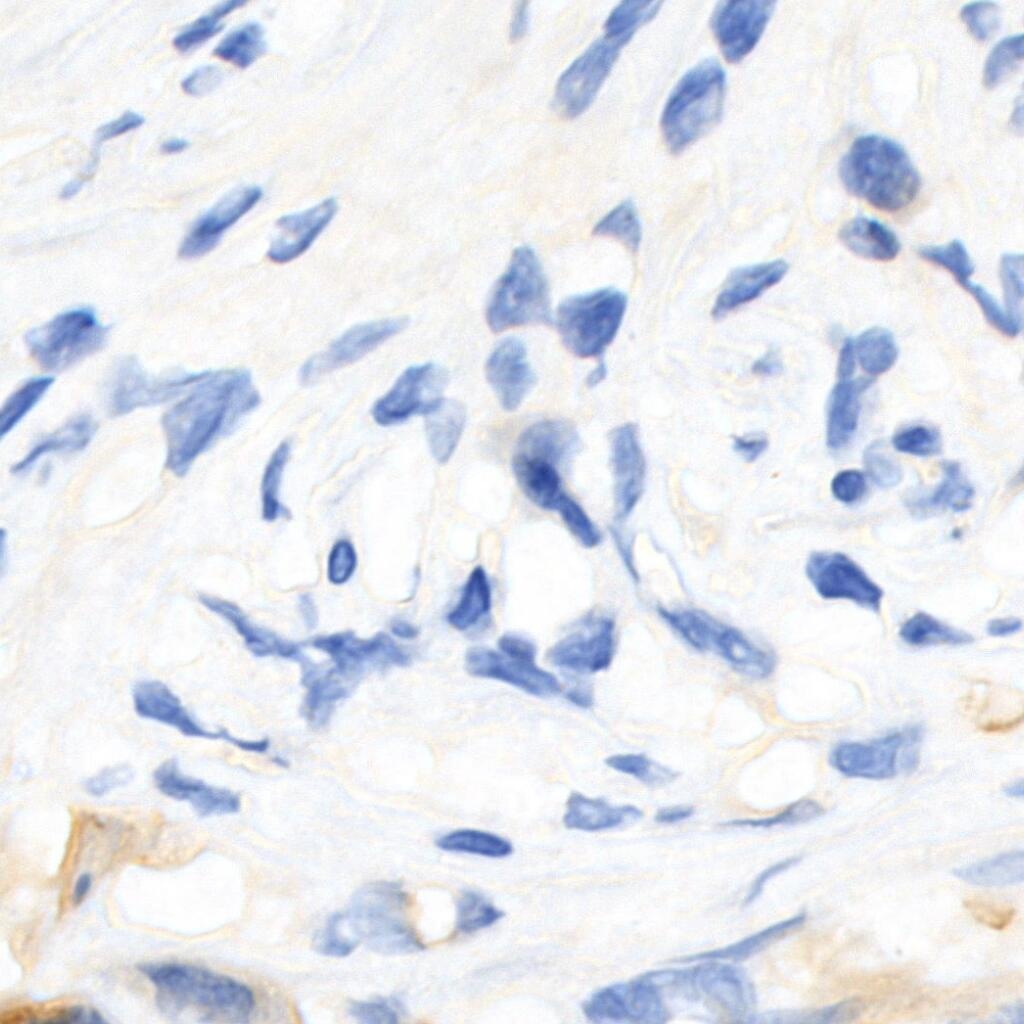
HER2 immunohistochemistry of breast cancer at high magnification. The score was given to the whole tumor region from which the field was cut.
{"region_her2_ihc_score": "0", "interpretation": "negative"}